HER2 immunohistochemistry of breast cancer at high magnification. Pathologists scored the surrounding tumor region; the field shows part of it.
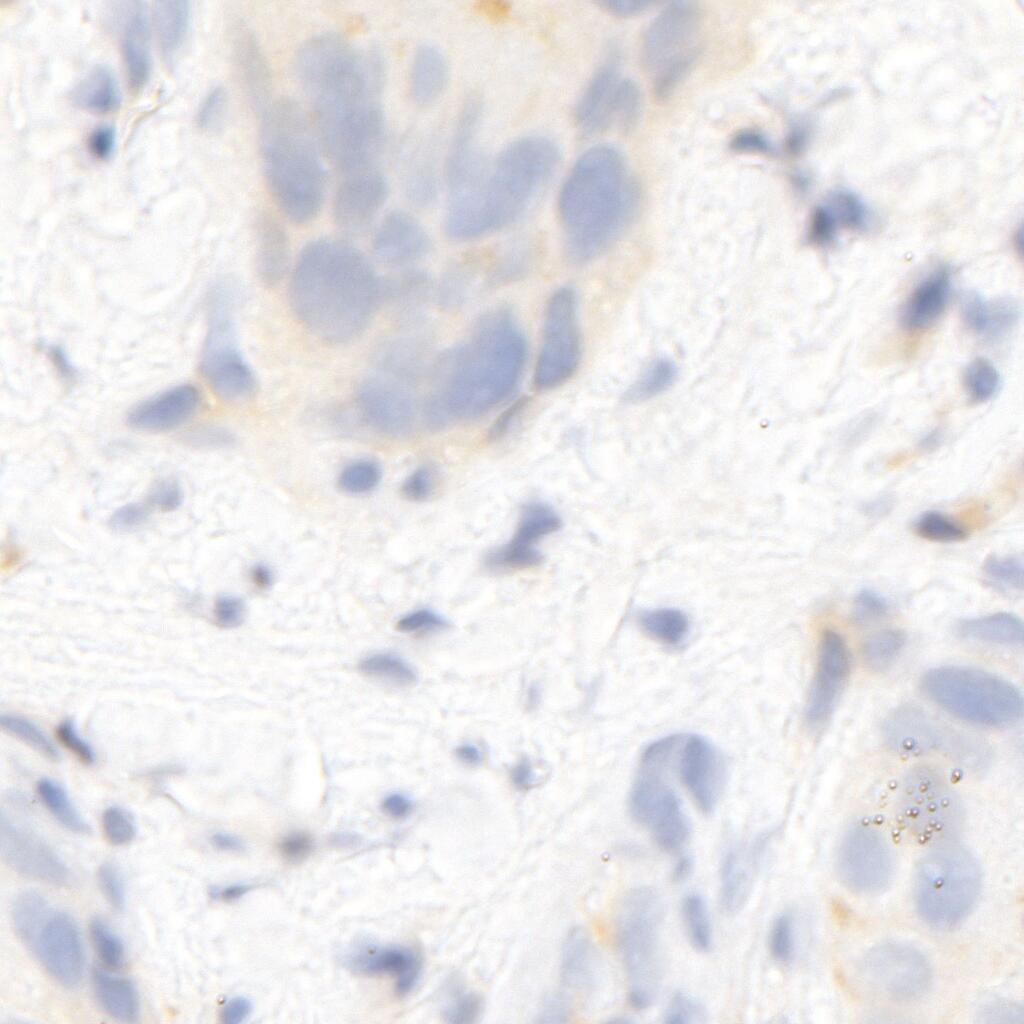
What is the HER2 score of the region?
IHC score of the tumor region: 0 (negative).